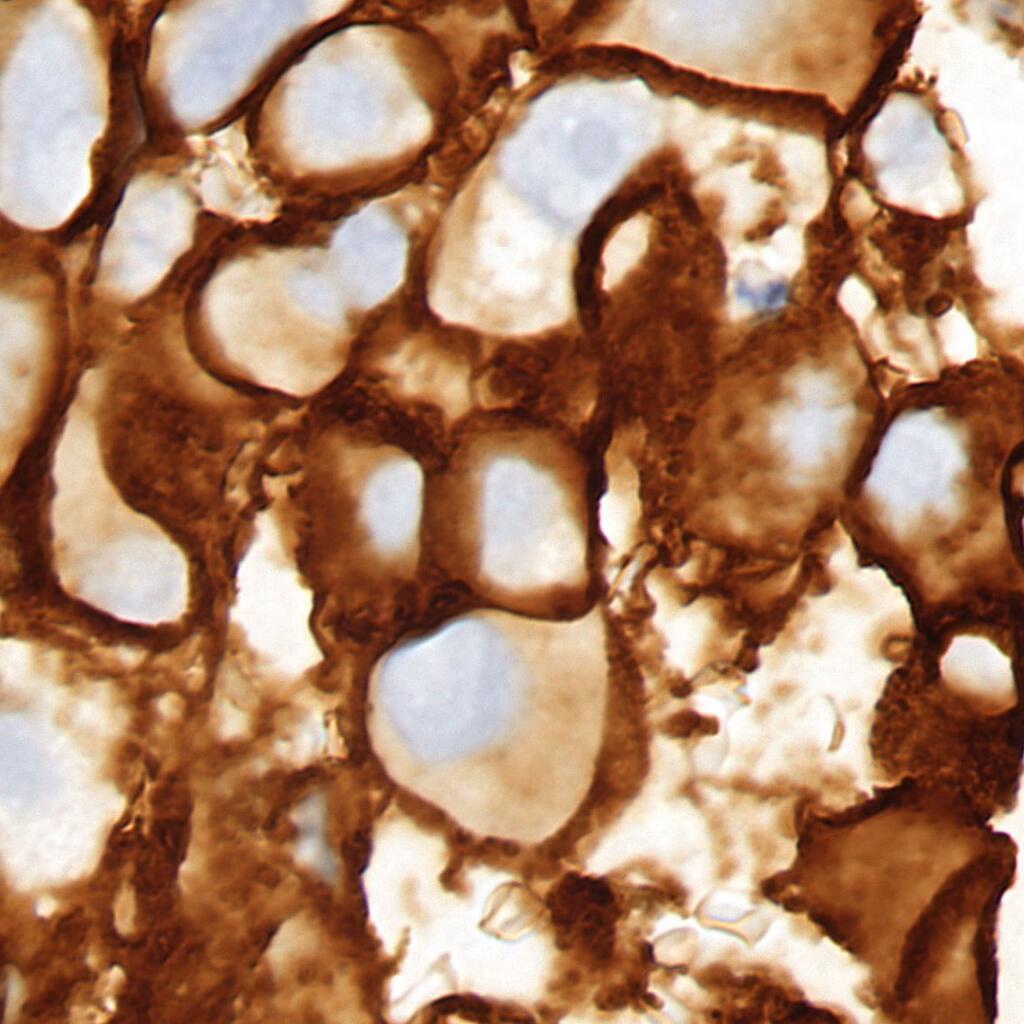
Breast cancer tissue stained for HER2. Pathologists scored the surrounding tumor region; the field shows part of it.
IHC score of the tumor region: 3+, positive.